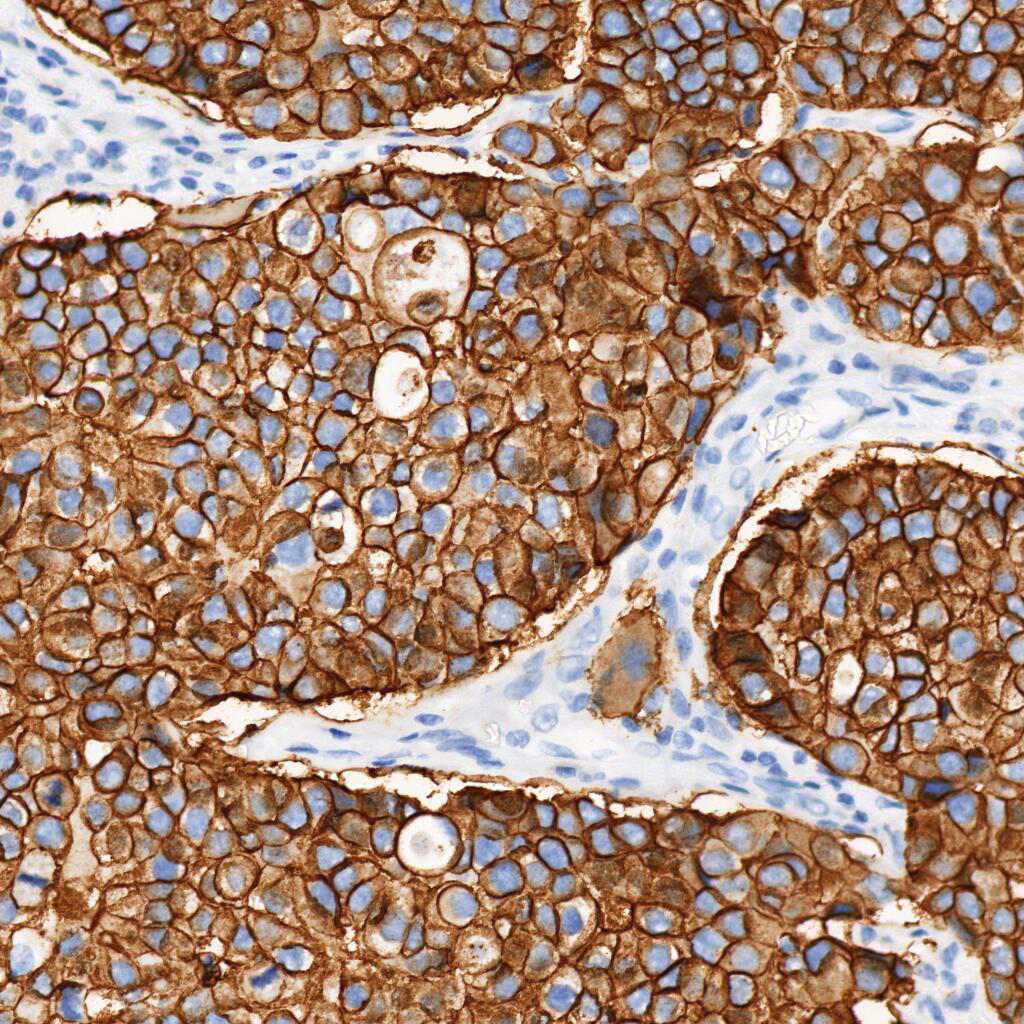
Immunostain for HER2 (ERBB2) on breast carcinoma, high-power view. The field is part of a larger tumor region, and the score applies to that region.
IHC score of the tumor region: 3+
Interpretation: positive